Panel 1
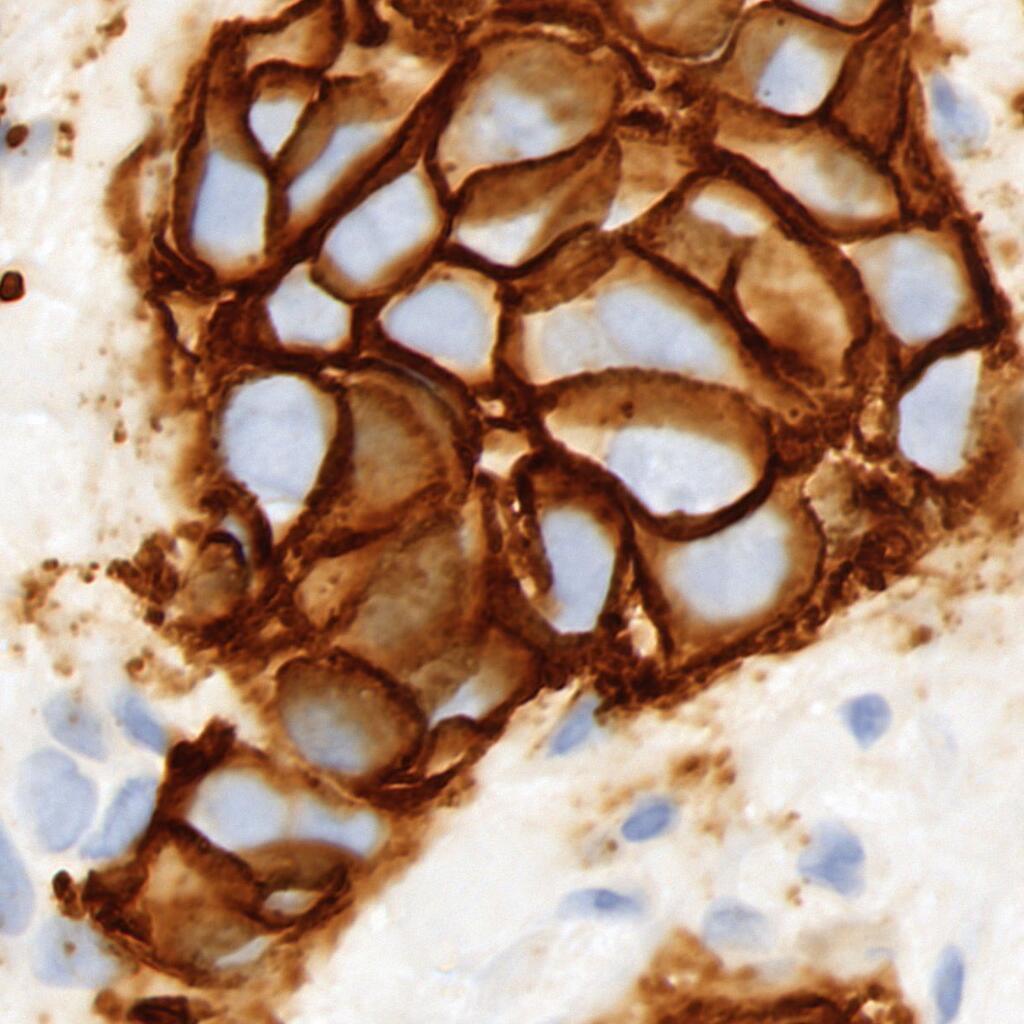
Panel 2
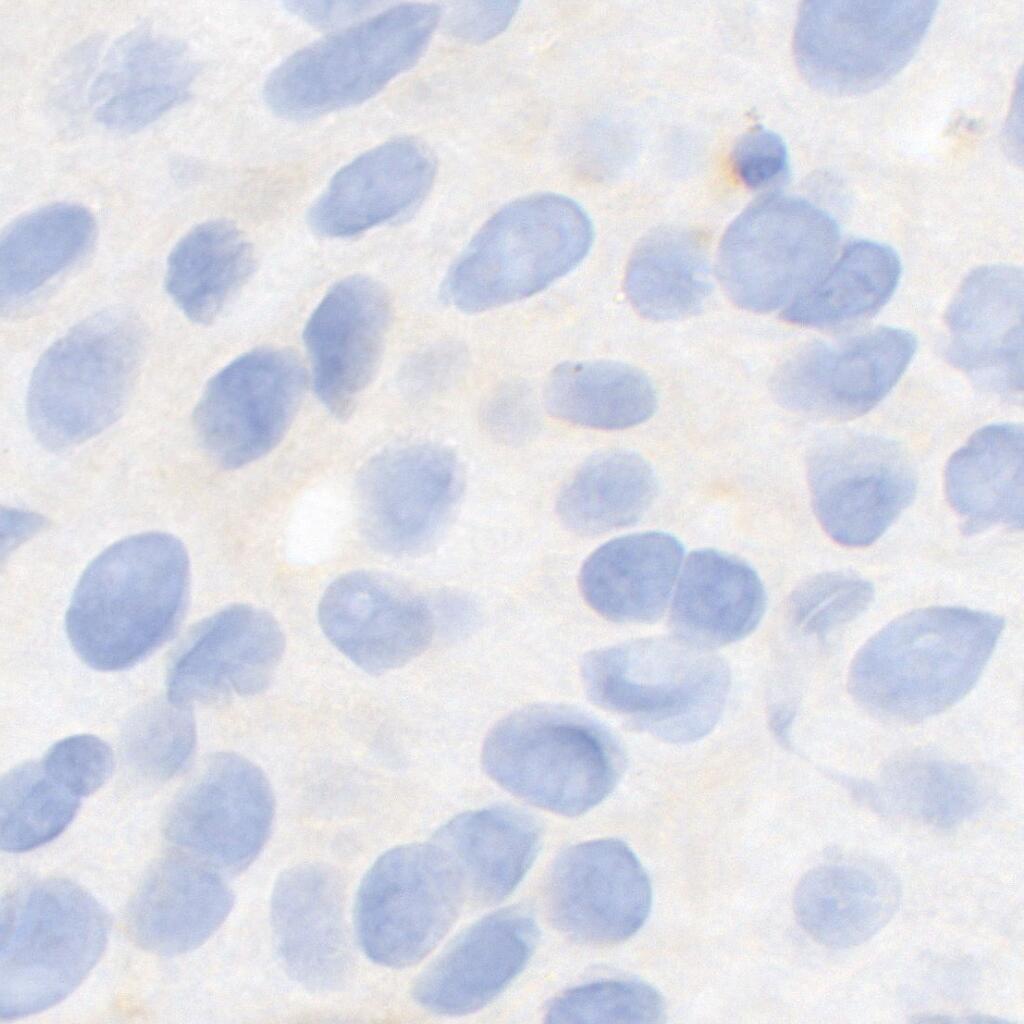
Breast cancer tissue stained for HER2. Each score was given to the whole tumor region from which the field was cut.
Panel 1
IHC score of the tumor region: 3+, positive.
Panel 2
IHC score of the tumor region: 0 (negative).